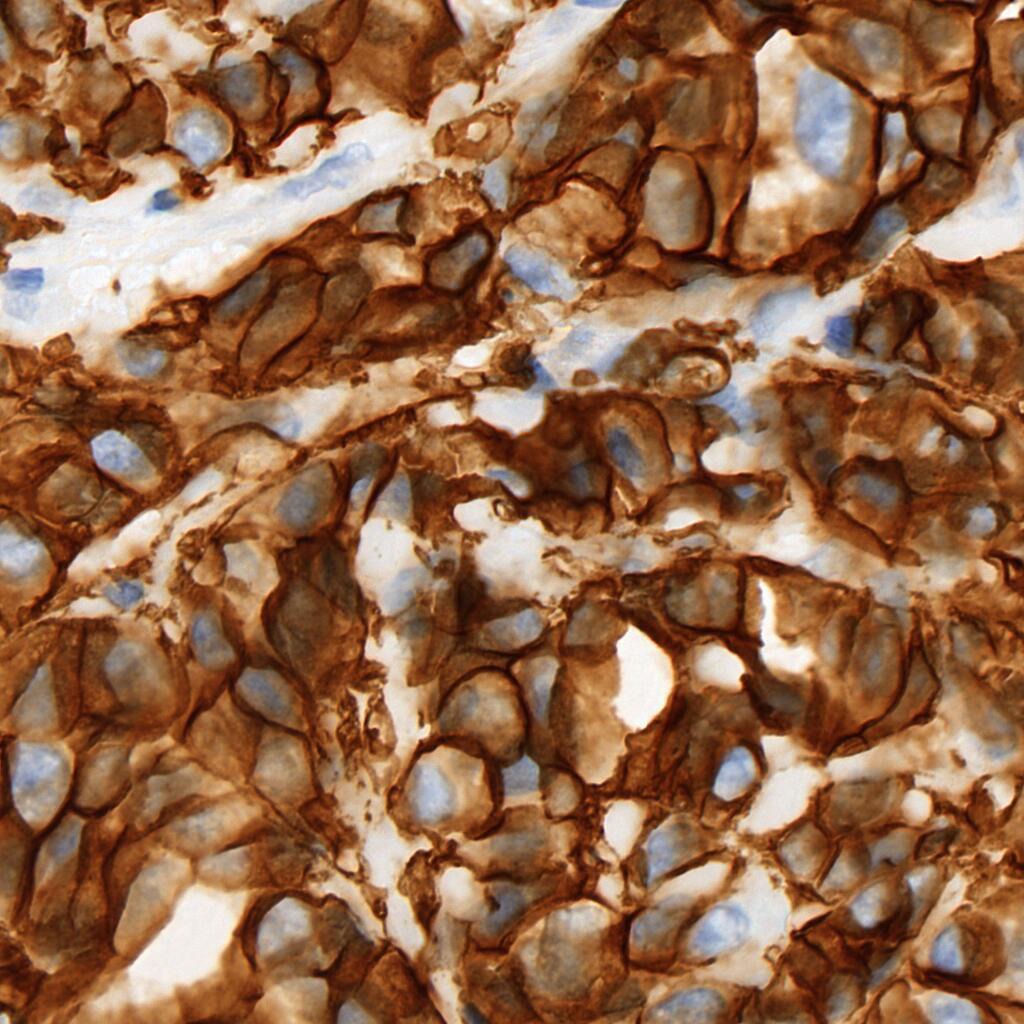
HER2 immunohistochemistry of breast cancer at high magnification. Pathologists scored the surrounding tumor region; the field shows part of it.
Region's HER2 IHC score: 3+
Interpretation: positive